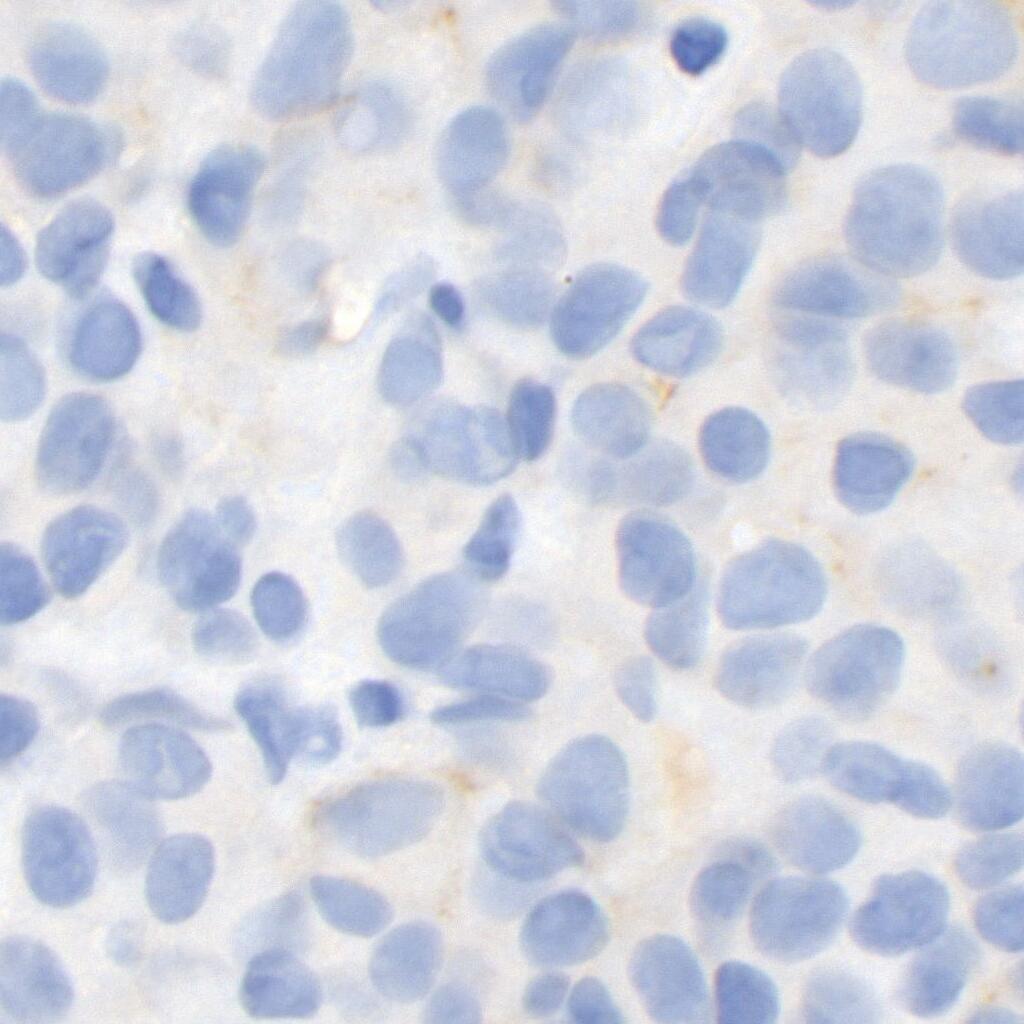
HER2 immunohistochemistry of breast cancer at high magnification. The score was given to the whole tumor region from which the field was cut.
The region scores 0, which is negative.